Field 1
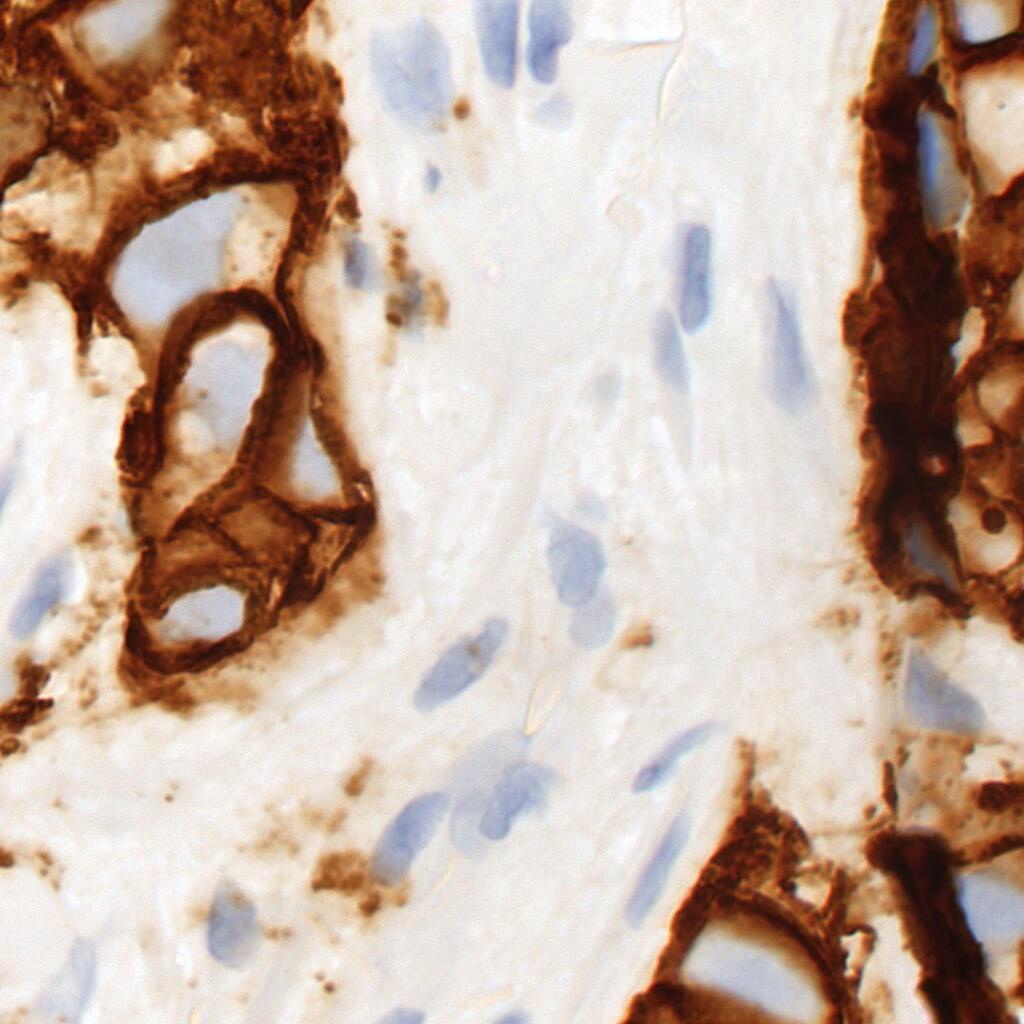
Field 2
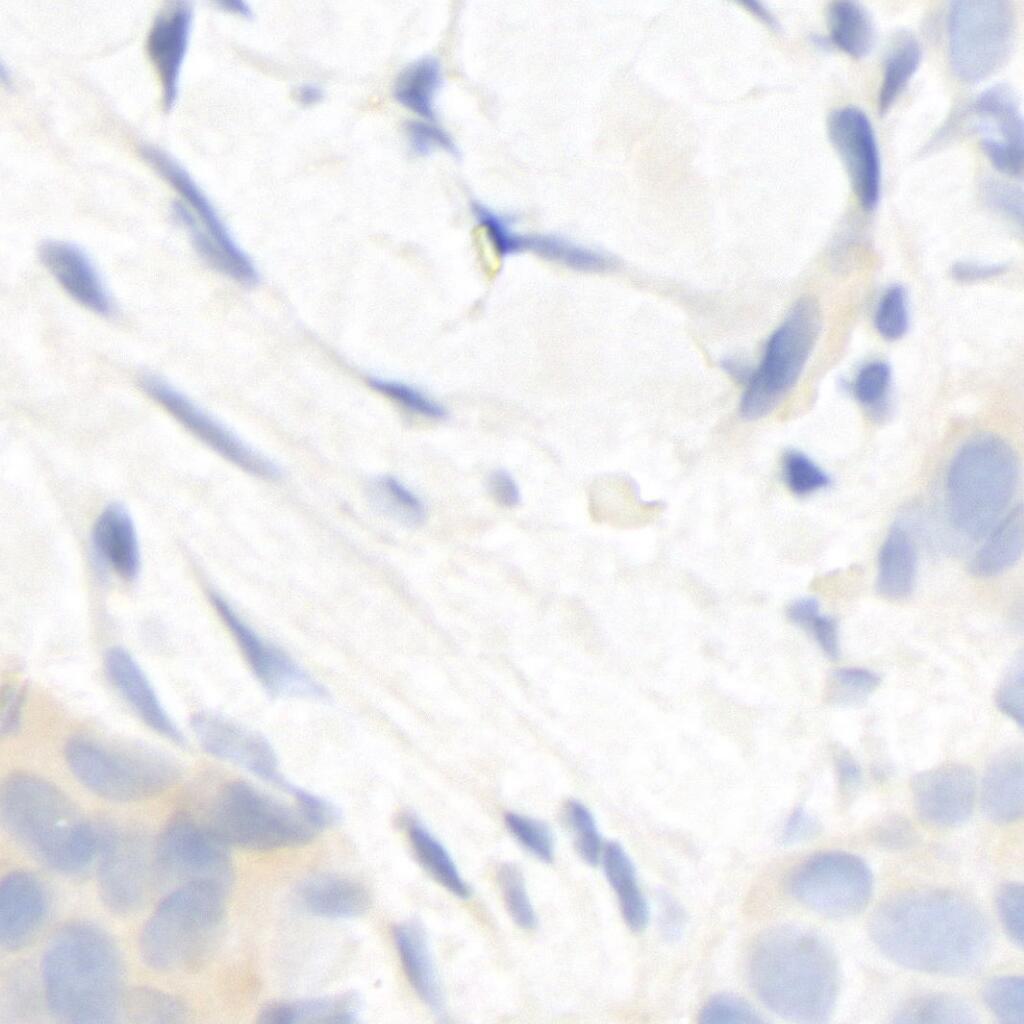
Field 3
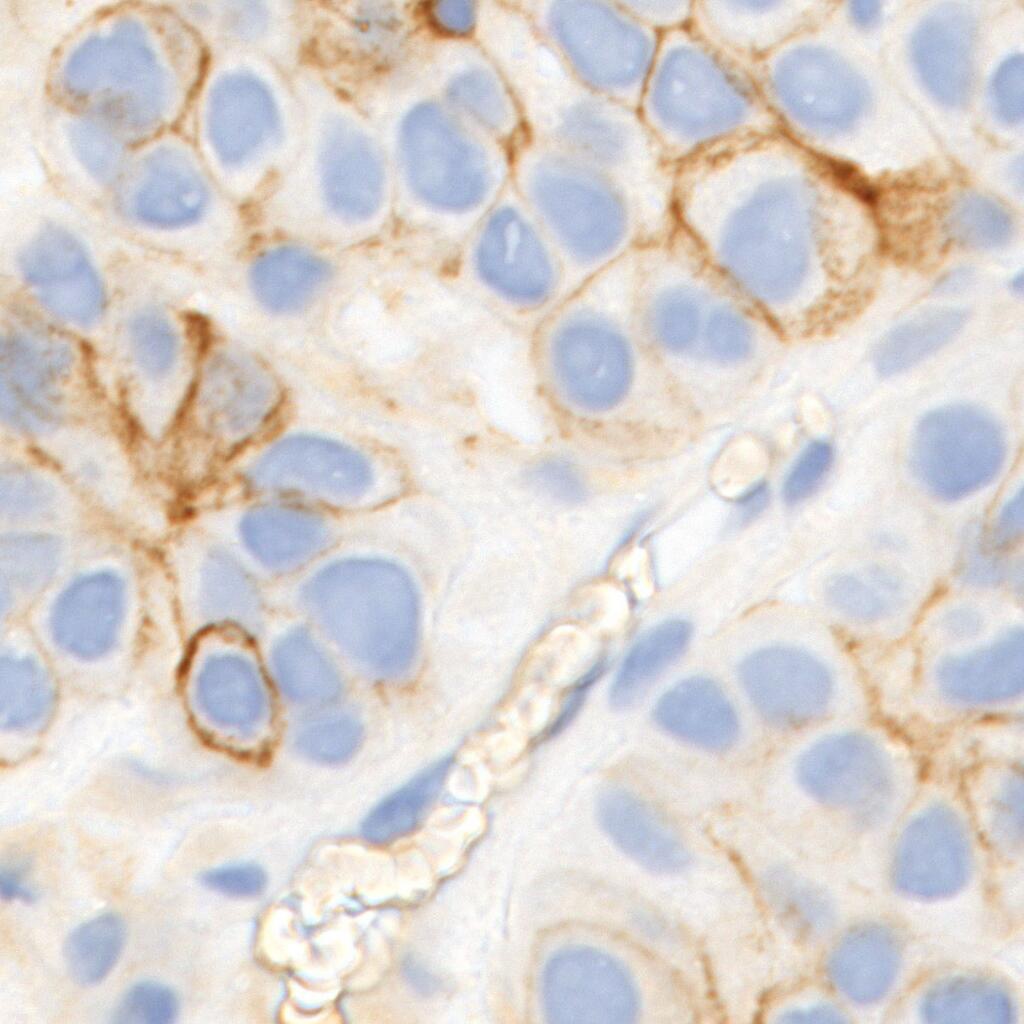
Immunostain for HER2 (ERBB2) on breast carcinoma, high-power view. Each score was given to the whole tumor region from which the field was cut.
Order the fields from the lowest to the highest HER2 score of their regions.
Field 2 (0), Field 3 (1+), Field 1 (3+).
Field 1: positive.
Field 2: negative.
Field 3: negative.